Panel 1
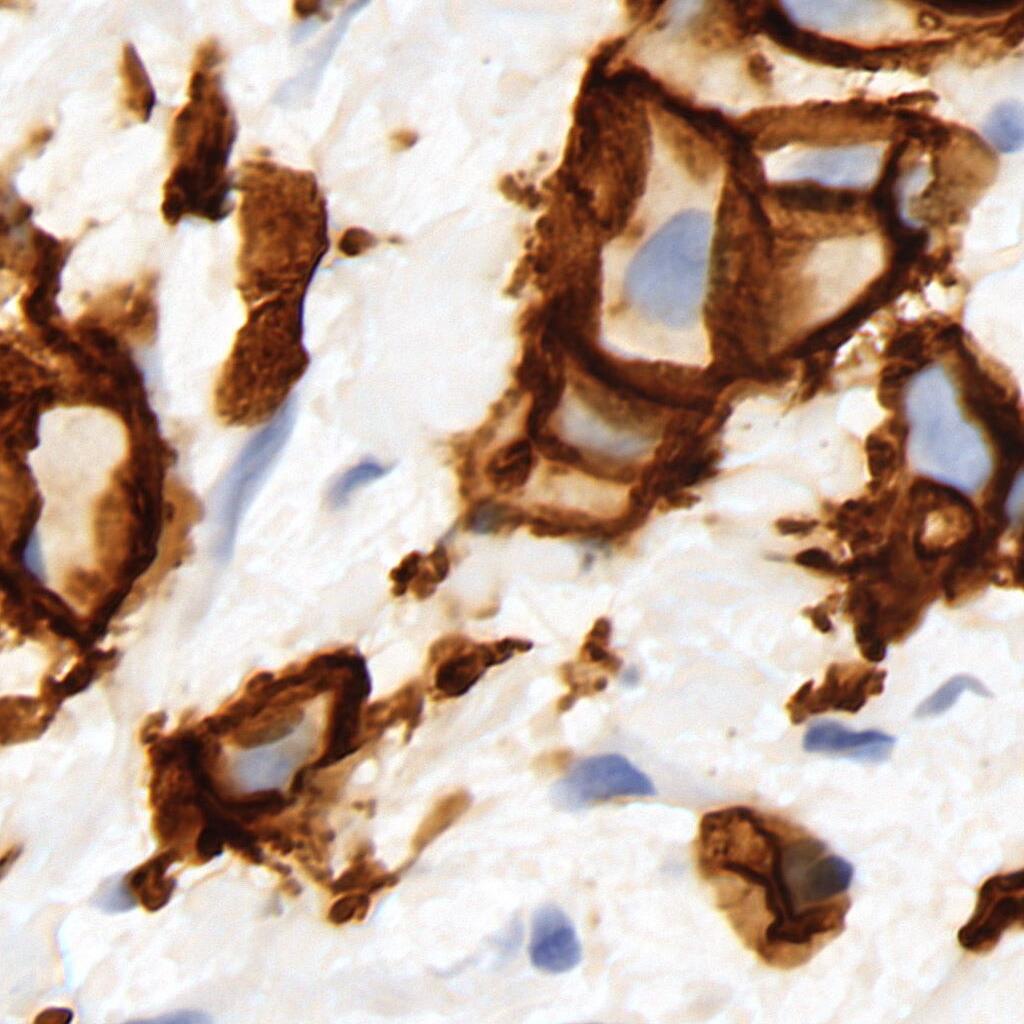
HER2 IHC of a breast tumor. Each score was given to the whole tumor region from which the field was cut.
Region's HER2 IHC score: 3+, positive. This score means intense, complete circumferential membrane staining in over 10% of tumor cells.
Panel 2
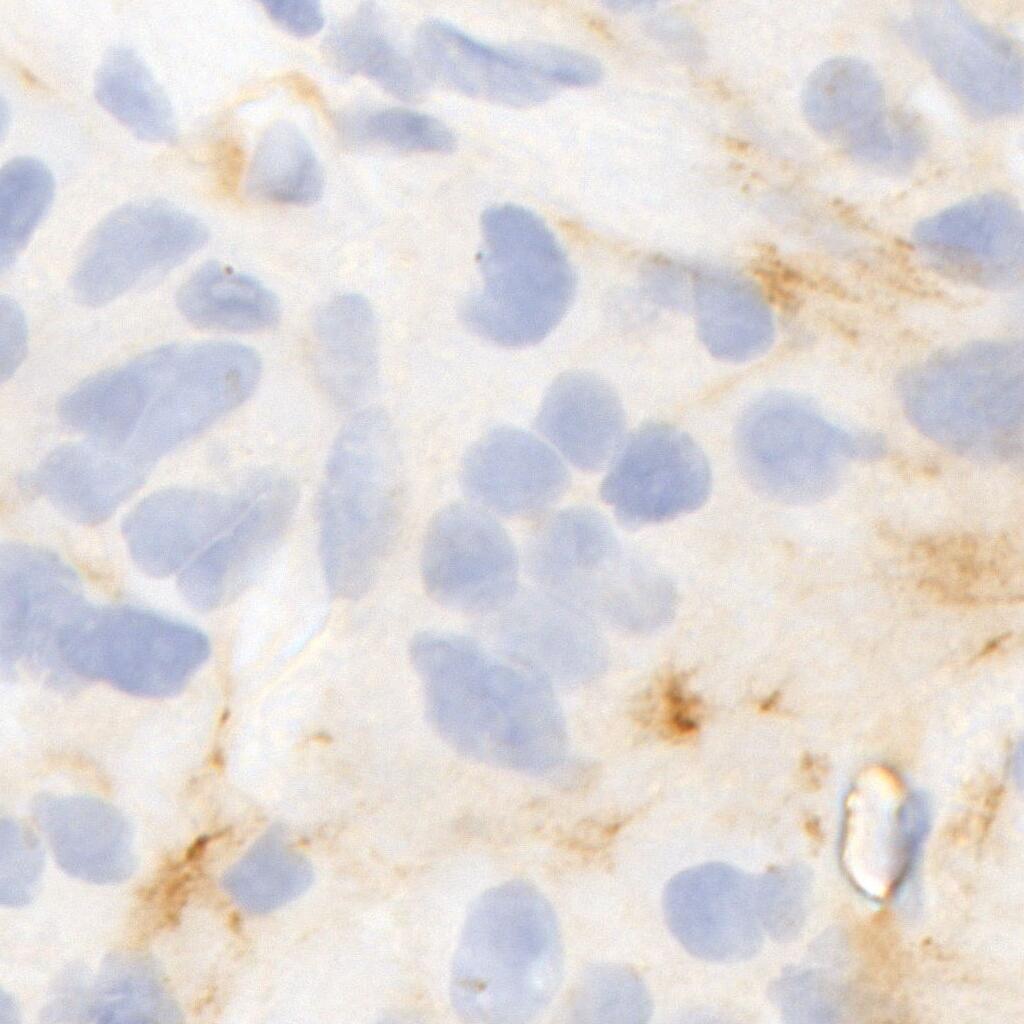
The region is negative for HER2 by immunohistochemistry (score 1+).
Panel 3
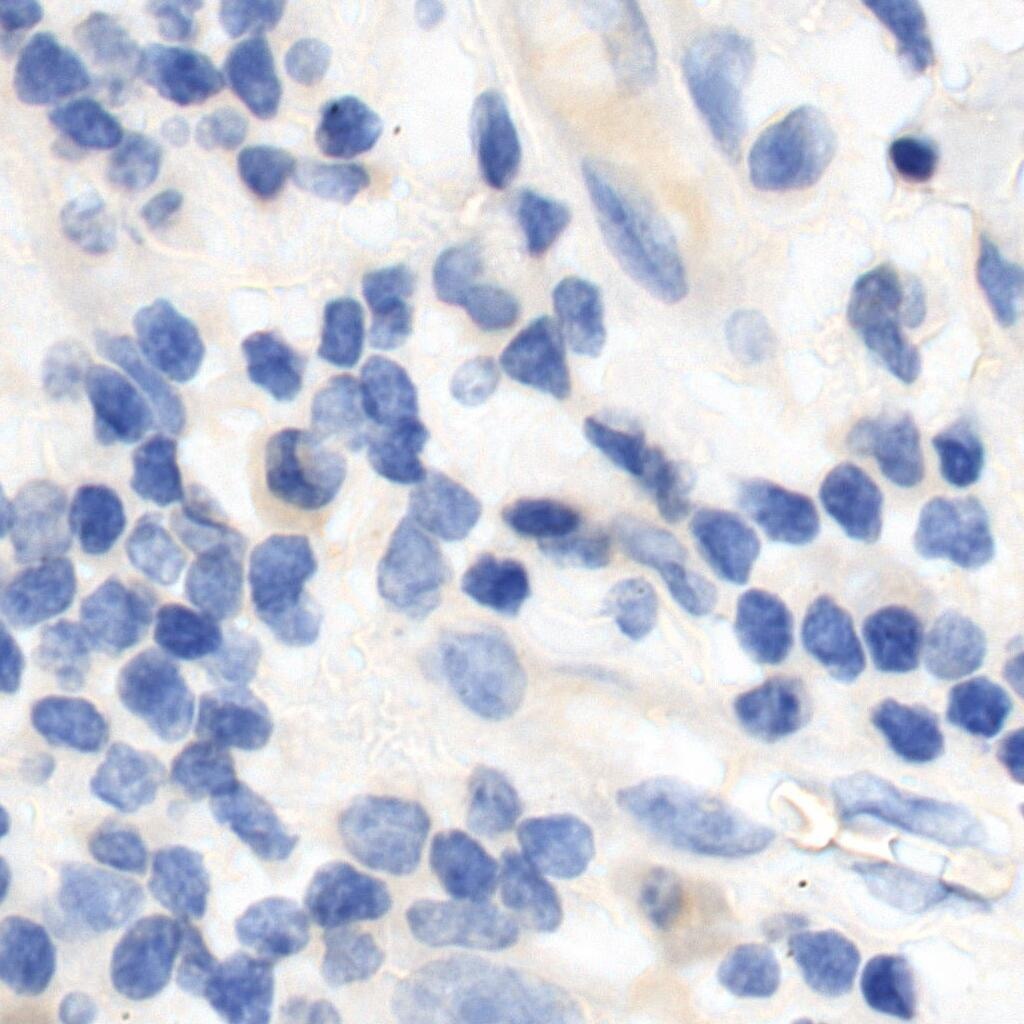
Region's HER2 IHC score: 0 (negative).